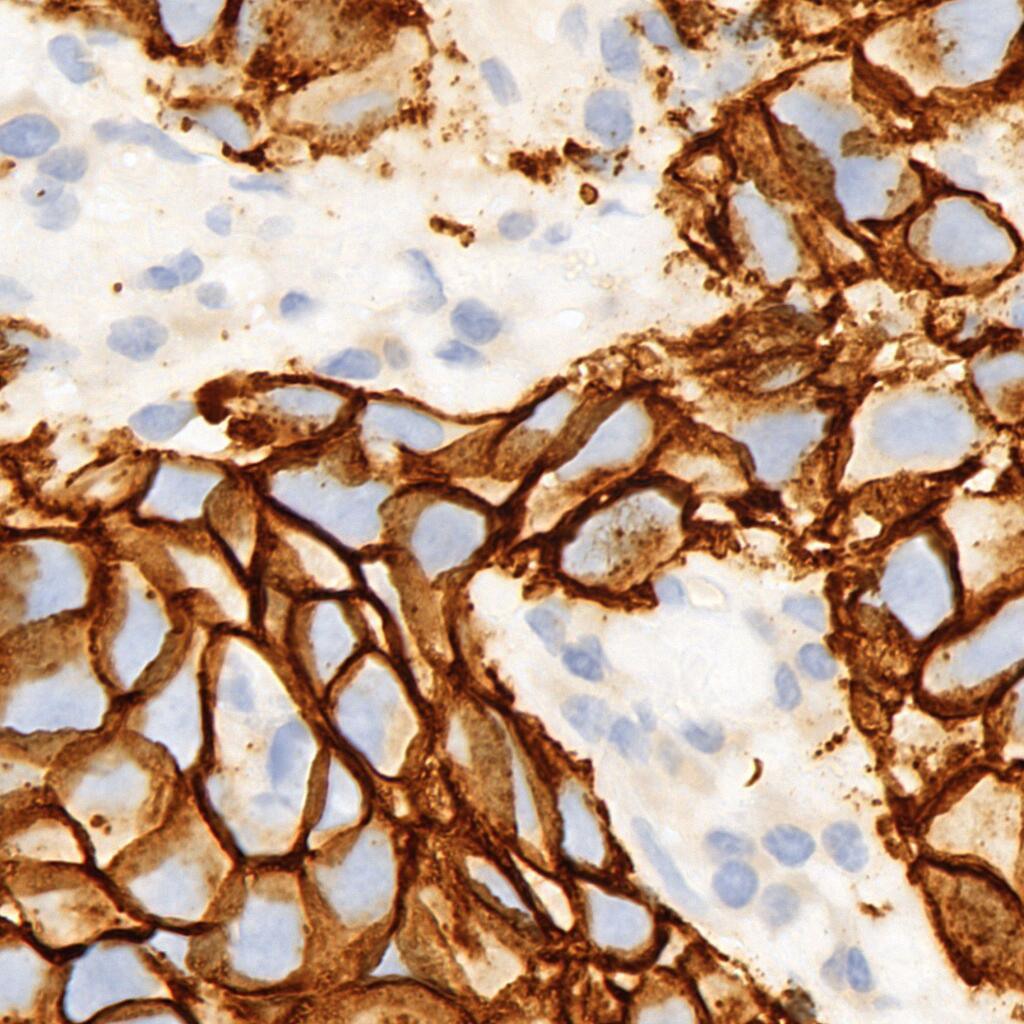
HER2 immunohistochemistry of breast cancer at high magnification.
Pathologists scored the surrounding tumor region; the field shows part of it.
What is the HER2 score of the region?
Region's HER2 IHC score: 3+ (positive).